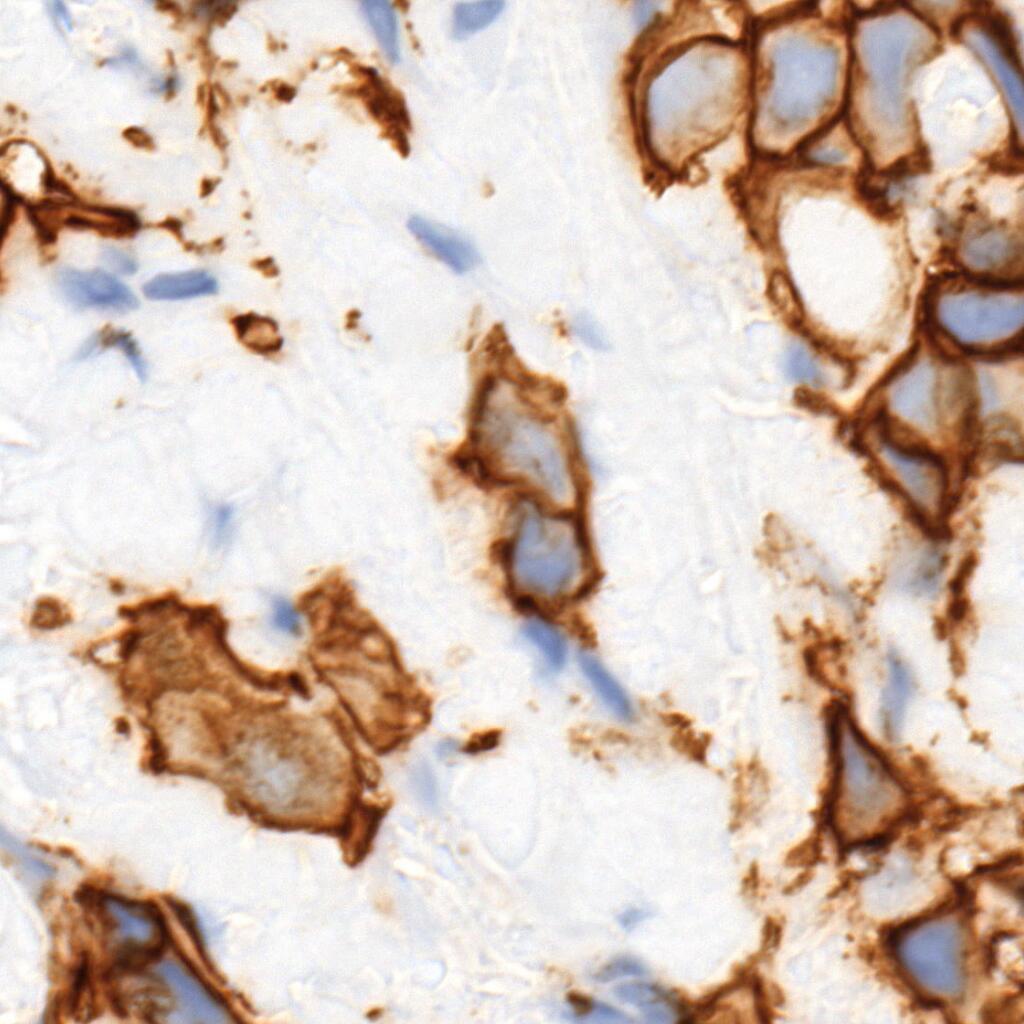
Breast cancer tissue stained for HER2.
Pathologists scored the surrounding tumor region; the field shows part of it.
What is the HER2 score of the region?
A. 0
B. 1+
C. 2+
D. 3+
D. 3+